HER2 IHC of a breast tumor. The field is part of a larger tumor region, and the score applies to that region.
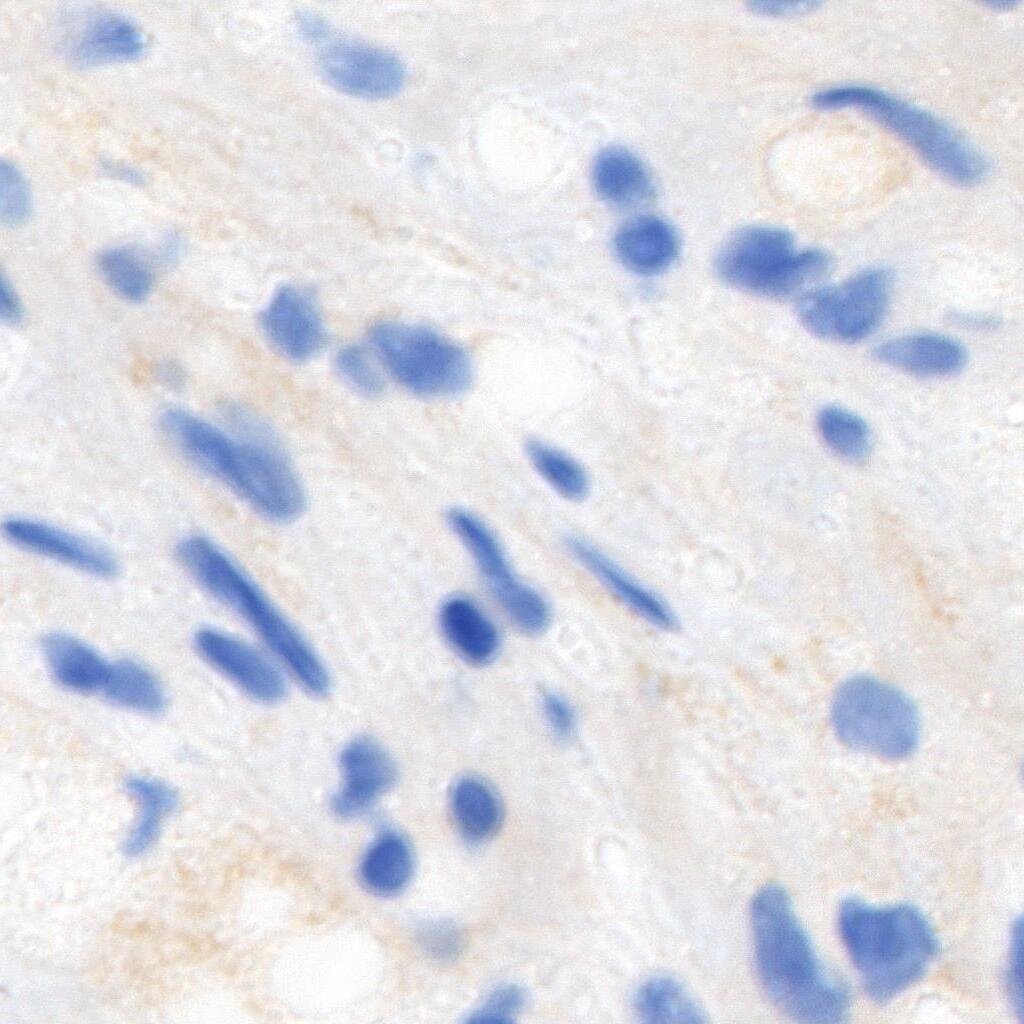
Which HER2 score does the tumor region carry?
IHC score of the tumor region: 0, negative.